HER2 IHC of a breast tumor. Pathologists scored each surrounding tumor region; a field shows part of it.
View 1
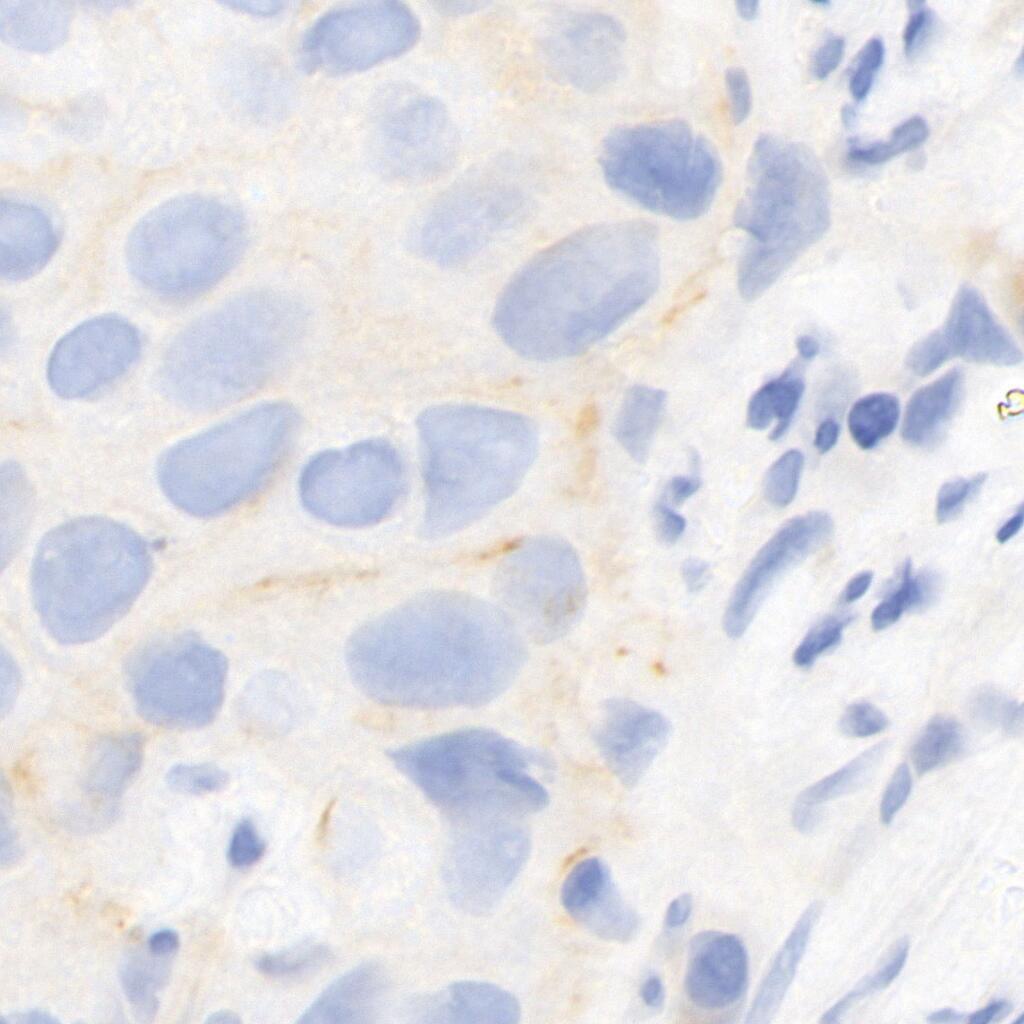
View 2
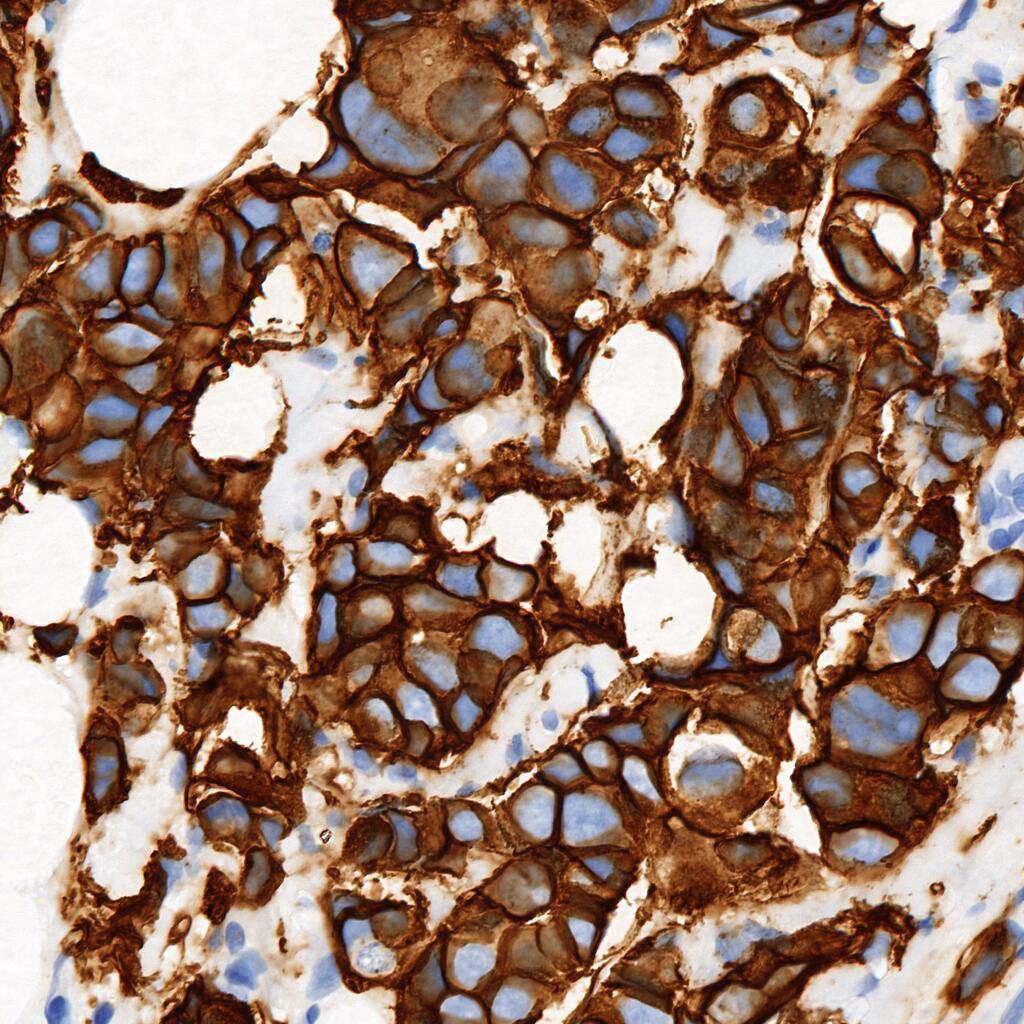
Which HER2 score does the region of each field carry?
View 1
The region scores 0, which is negative.
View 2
The region scores 3+, a score defined as strong, complete circumferential membrane staining in more than 10% of tumor cells. The result is positive.